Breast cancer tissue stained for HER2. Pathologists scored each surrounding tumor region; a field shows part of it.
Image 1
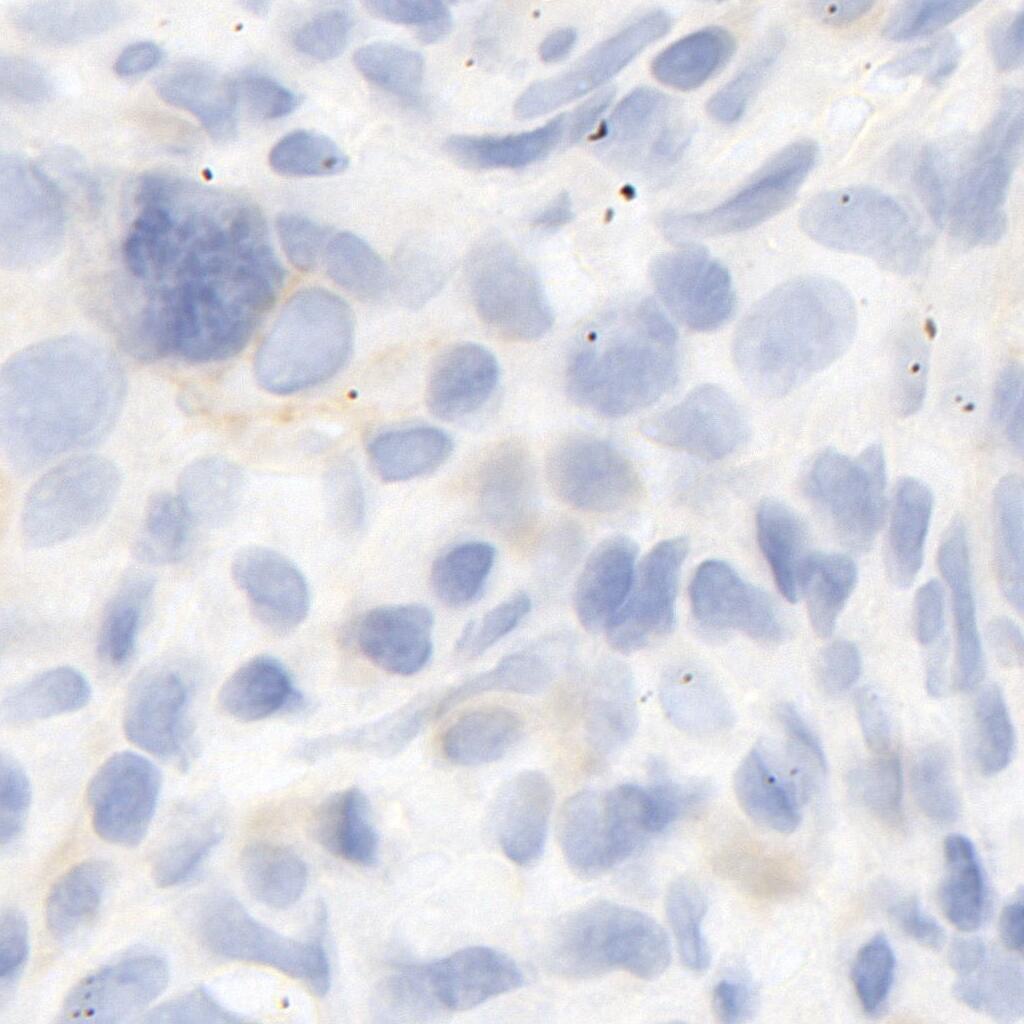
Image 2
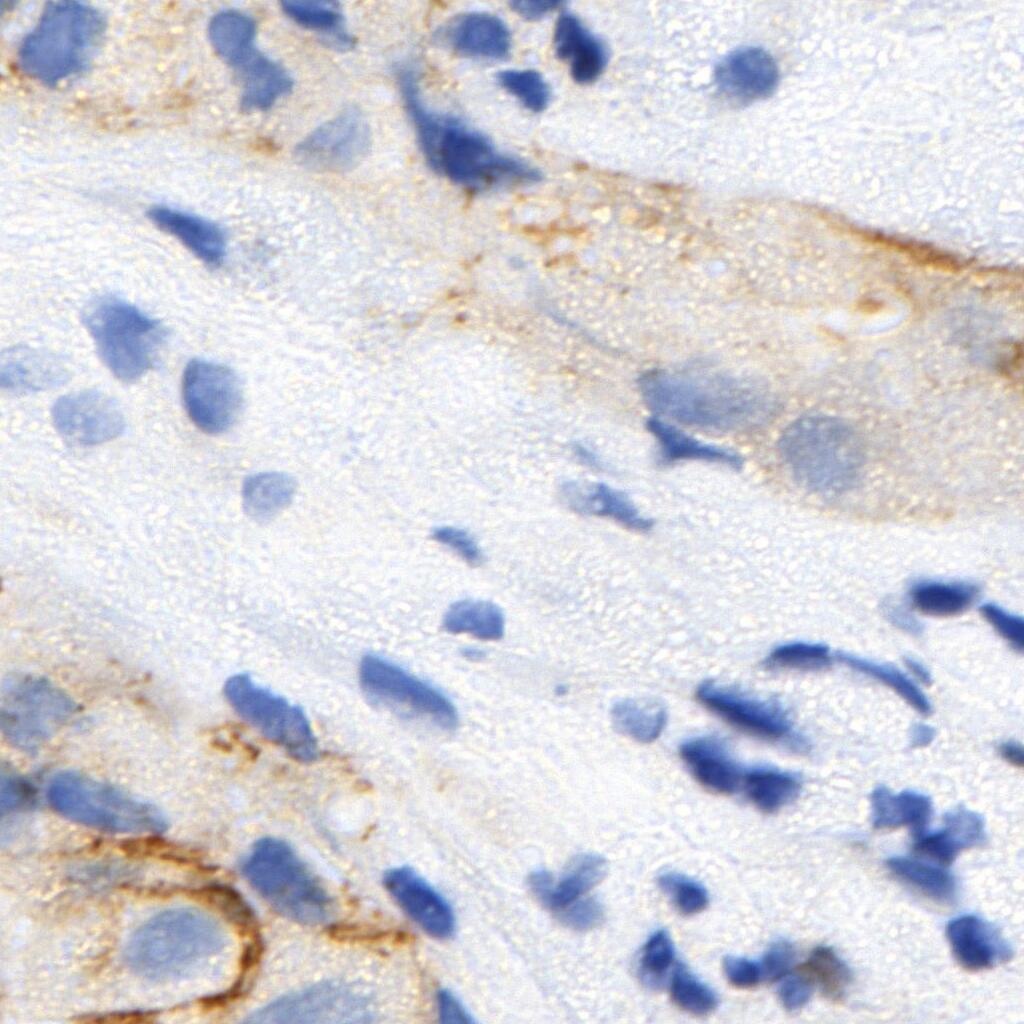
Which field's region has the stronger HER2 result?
The region of Image 2 (2+) scores higher than the region of Image 1 (0).
Image 1: negative.
Image 2: equivocal.